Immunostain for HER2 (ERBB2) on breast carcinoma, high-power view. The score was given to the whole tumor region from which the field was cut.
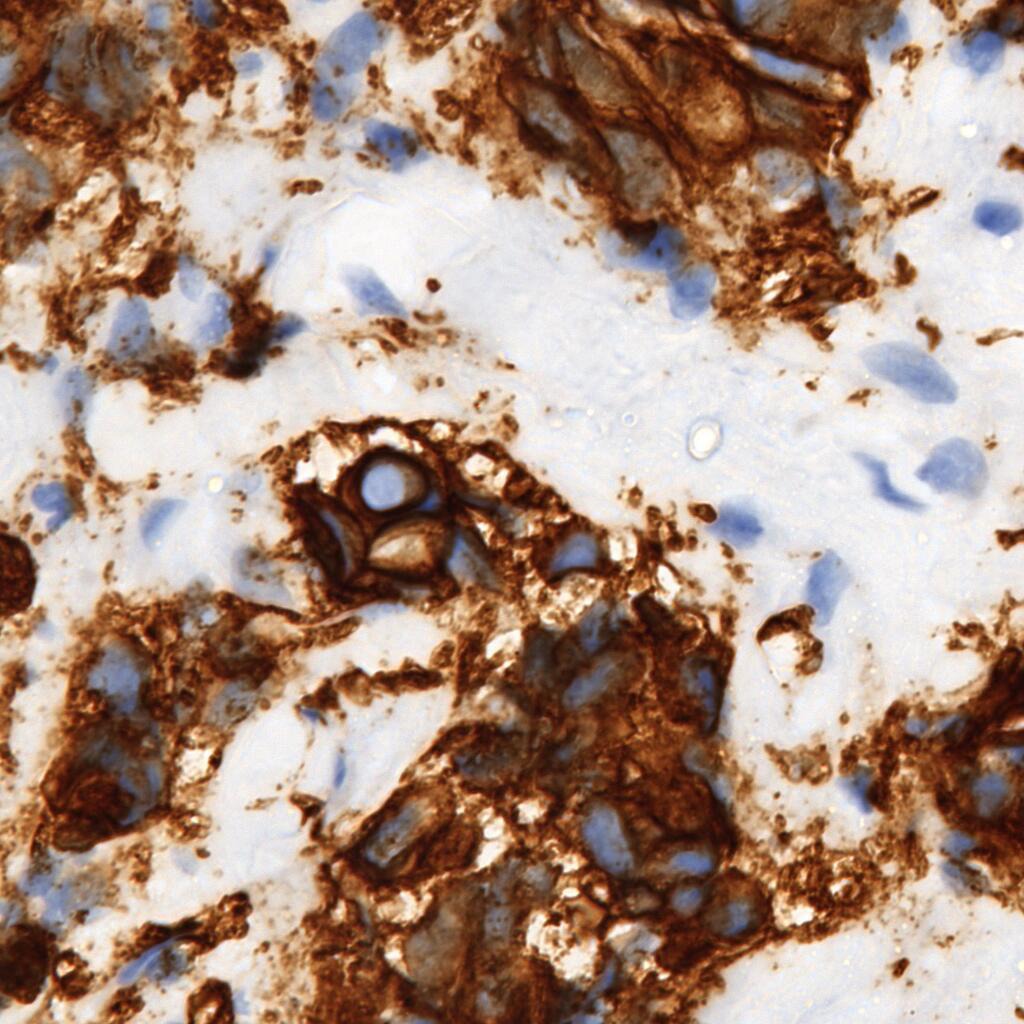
Region's HER2 IHC score: 3+, positive.